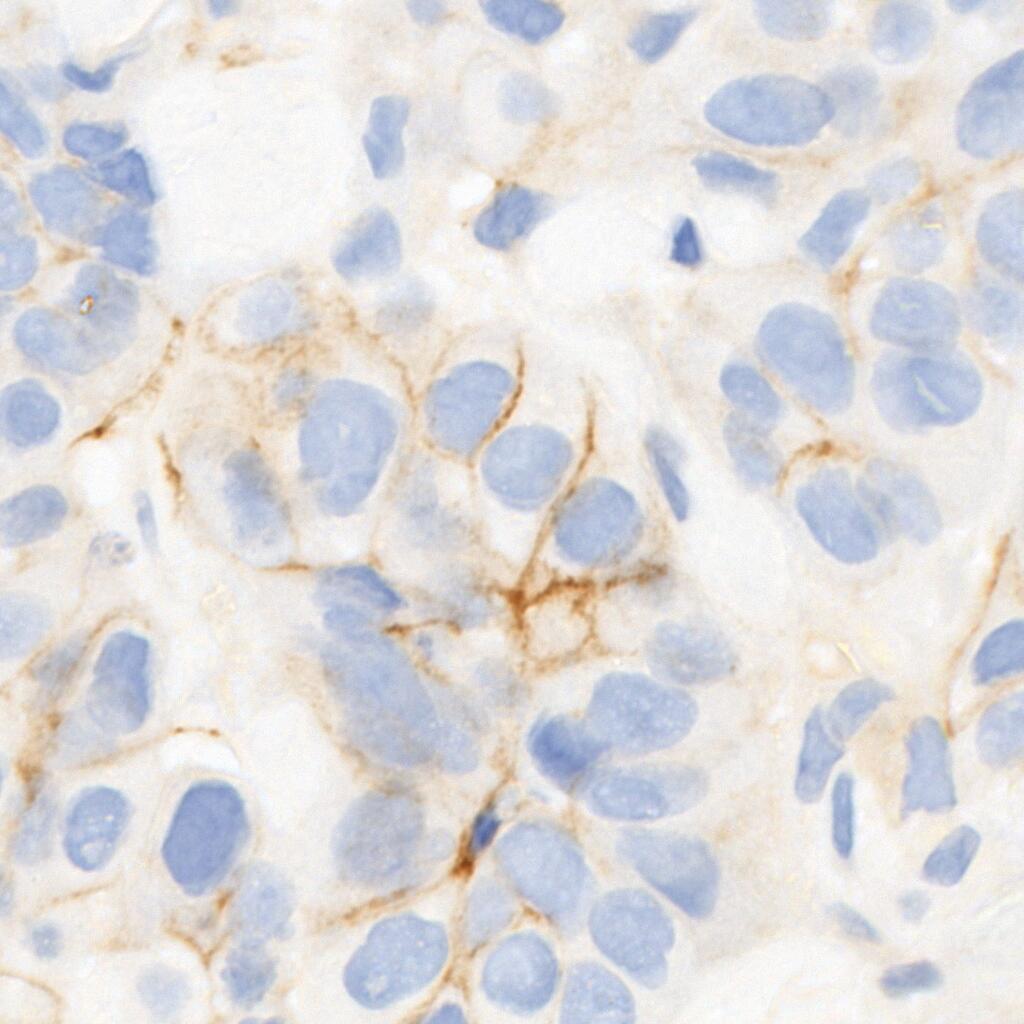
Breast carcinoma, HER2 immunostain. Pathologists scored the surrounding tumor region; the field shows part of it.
The region scores 1+, a score defined as faint or weak, incomplete membrane staining. The result is negative.